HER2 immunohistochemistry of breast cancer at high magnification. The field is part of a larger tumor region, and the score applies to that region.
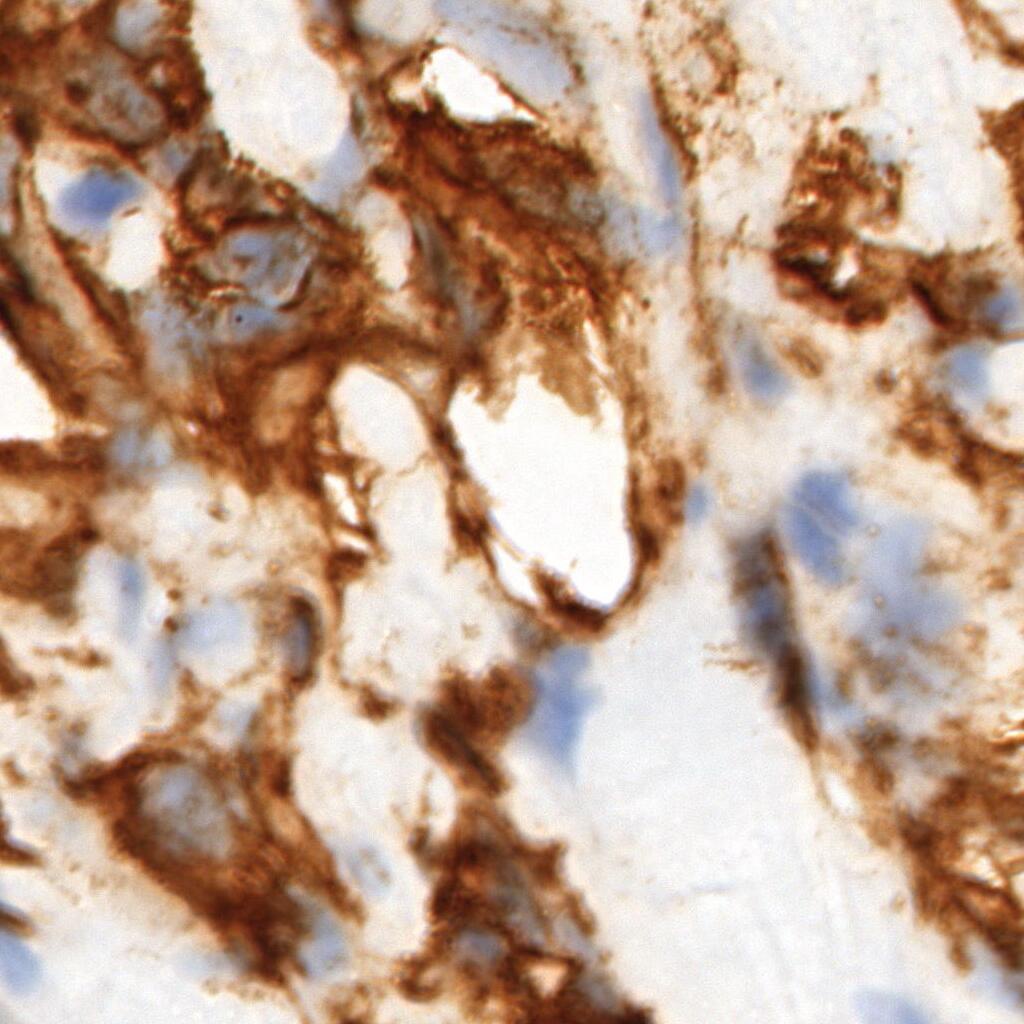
IHC score of the tumor region: 3+
Interpretation: positive